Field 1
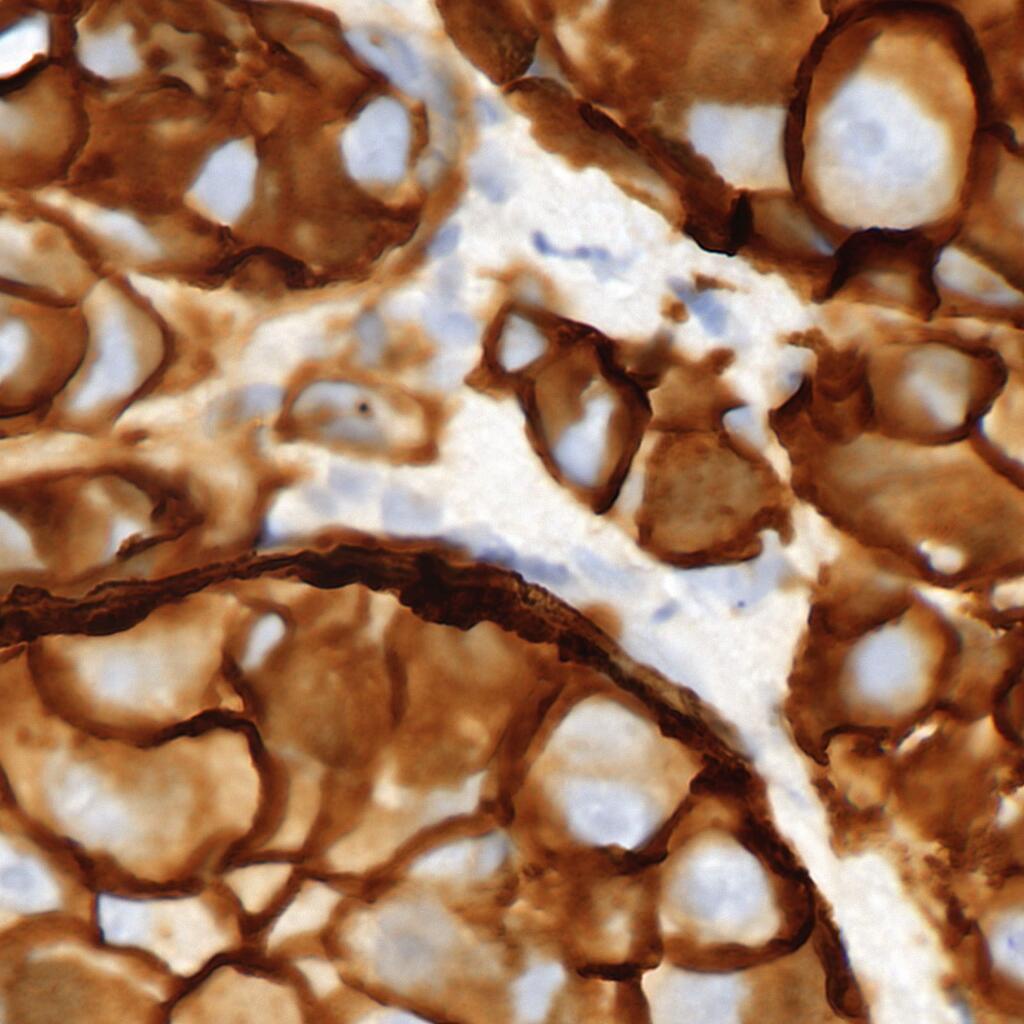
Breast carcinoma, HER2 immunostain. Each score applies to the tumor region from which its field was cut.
{"region_her2_ihc_score": "3+", "interpretation": "positive"}
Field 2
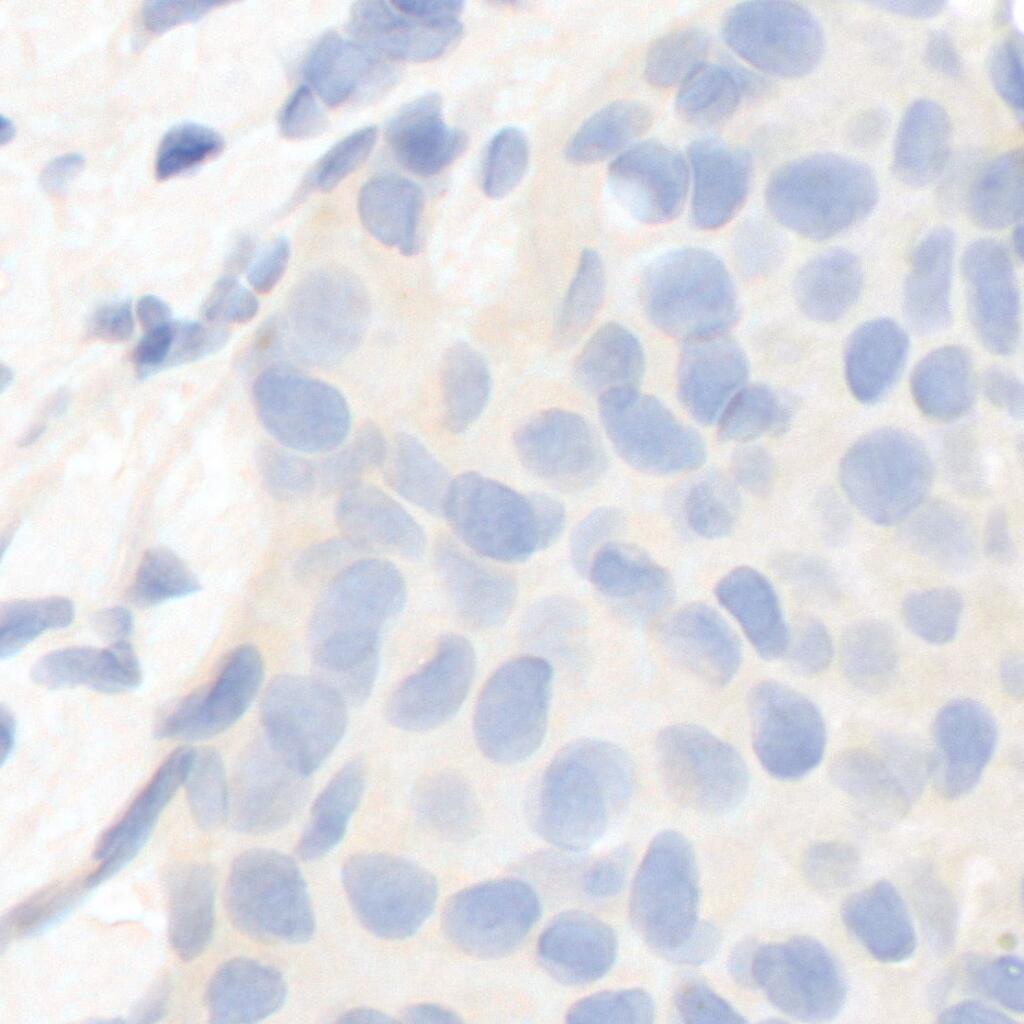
{"region_her2_score": "0", "interpretation": "negative"}